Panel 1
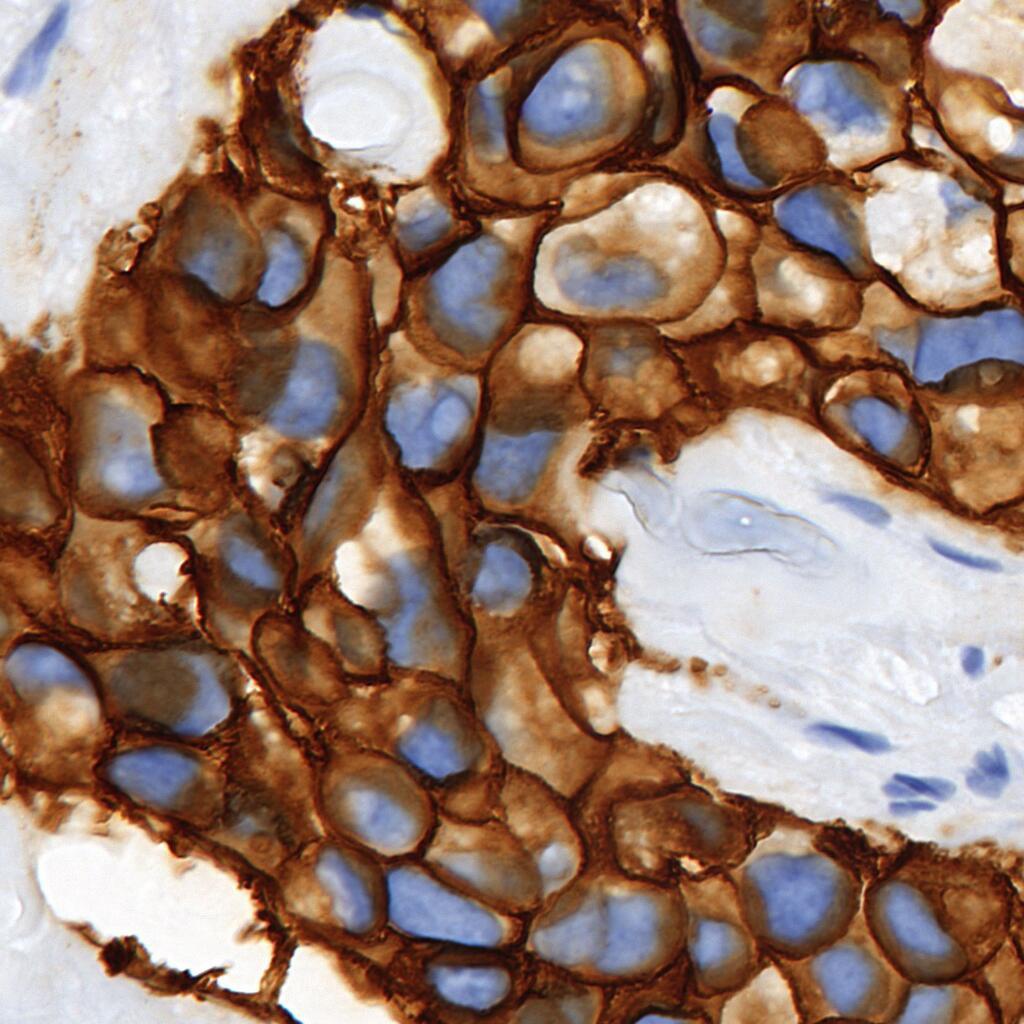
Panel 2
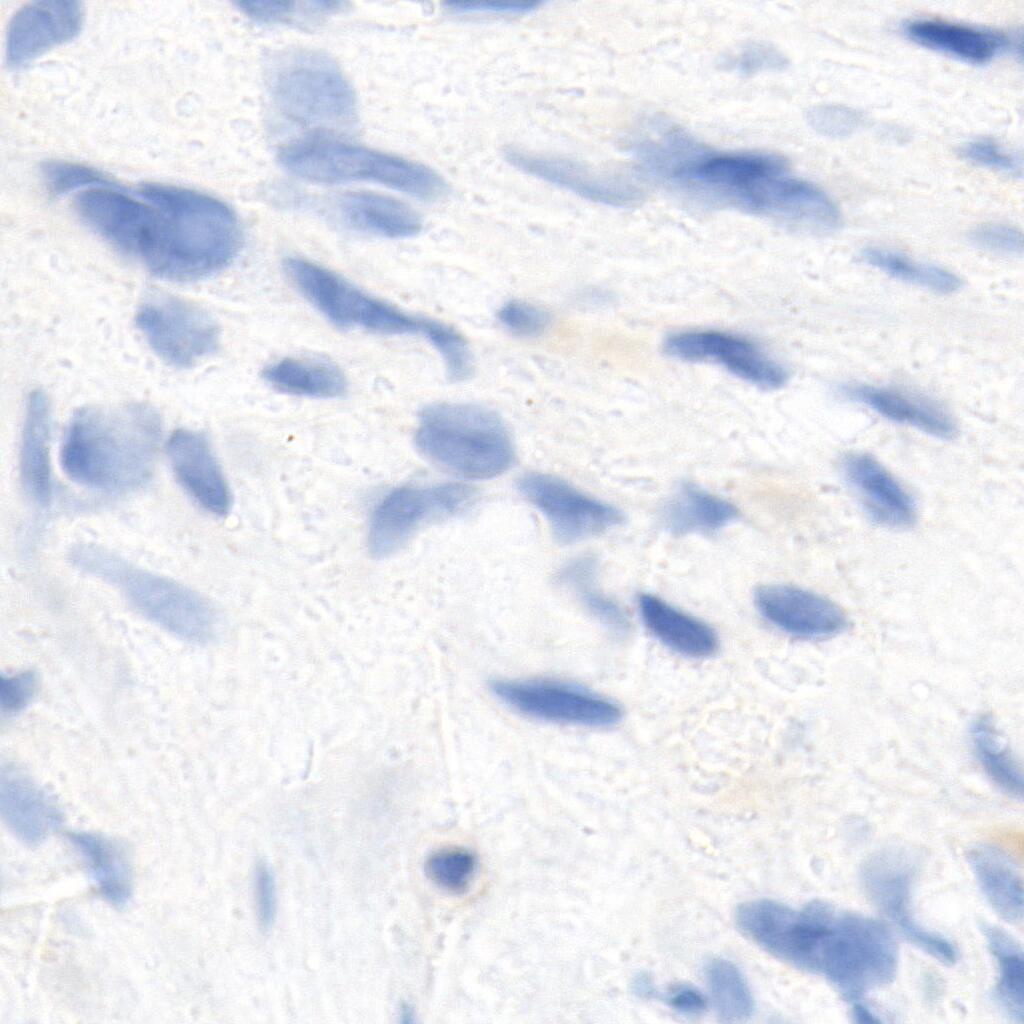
HER2 IHC of a breast tumor.
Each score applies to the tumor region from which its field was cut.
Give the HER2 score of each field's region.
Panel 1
IHC score of the tumor region: 3+, positive. This score means strong, complete circumferential membrane staining in more than 10% of tumor cells.
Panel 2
HER2 score of the region: 0 (negative).